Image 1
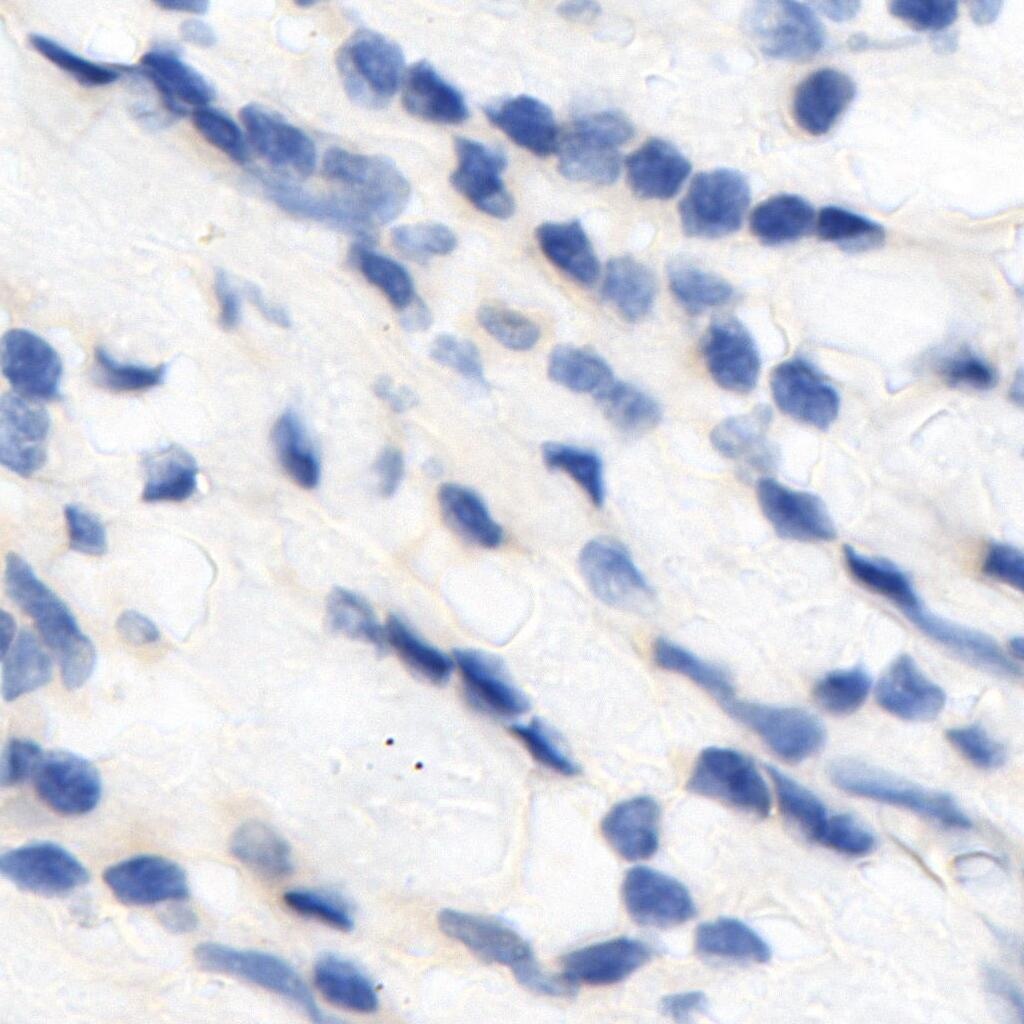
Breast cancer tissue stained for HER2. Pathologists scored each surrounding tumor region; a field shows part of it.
HER2 score of the region: 0, negative. One field does not decide a patient's score, which is read over all tumor cells in the specimen.
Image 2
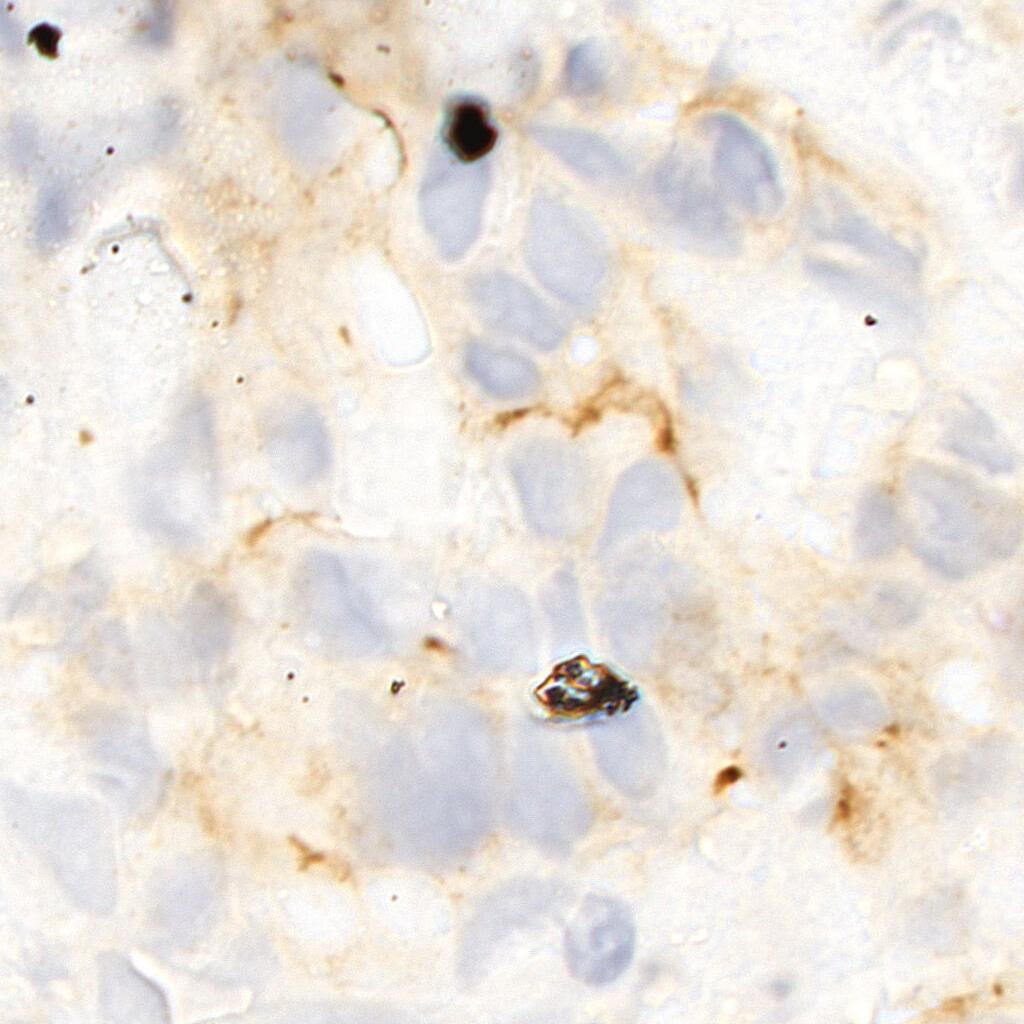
The region scores 1+, a score defined as faint or weak, incomplete membrane staining. The result is negative.